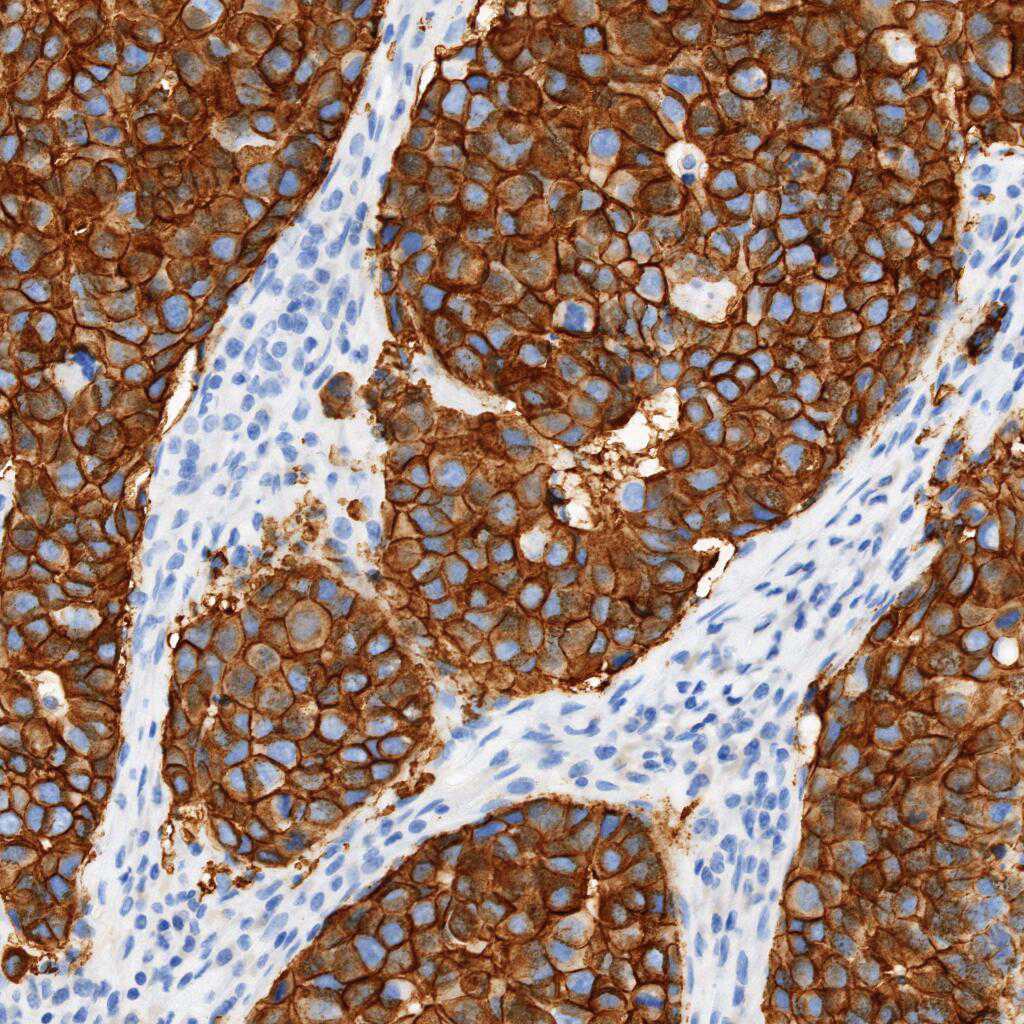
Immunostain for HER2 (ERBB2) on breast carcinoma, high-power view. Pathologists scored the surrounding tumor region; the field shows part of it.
IHC score of the tumor region: 3+
Interpretation: positive